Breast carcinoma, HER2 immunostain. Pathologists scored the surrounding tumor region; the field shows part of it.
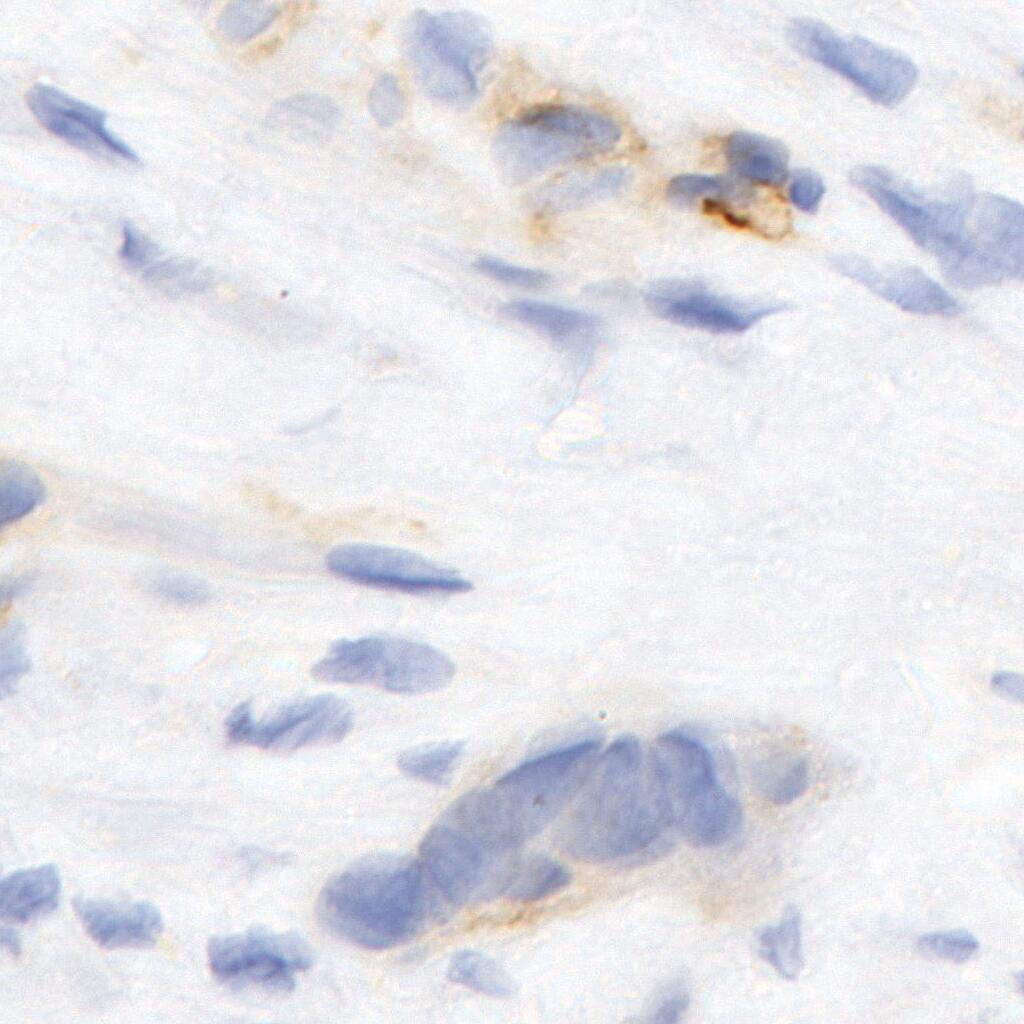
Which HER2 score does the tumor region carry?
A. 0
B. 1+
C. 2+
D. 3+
B. 1+